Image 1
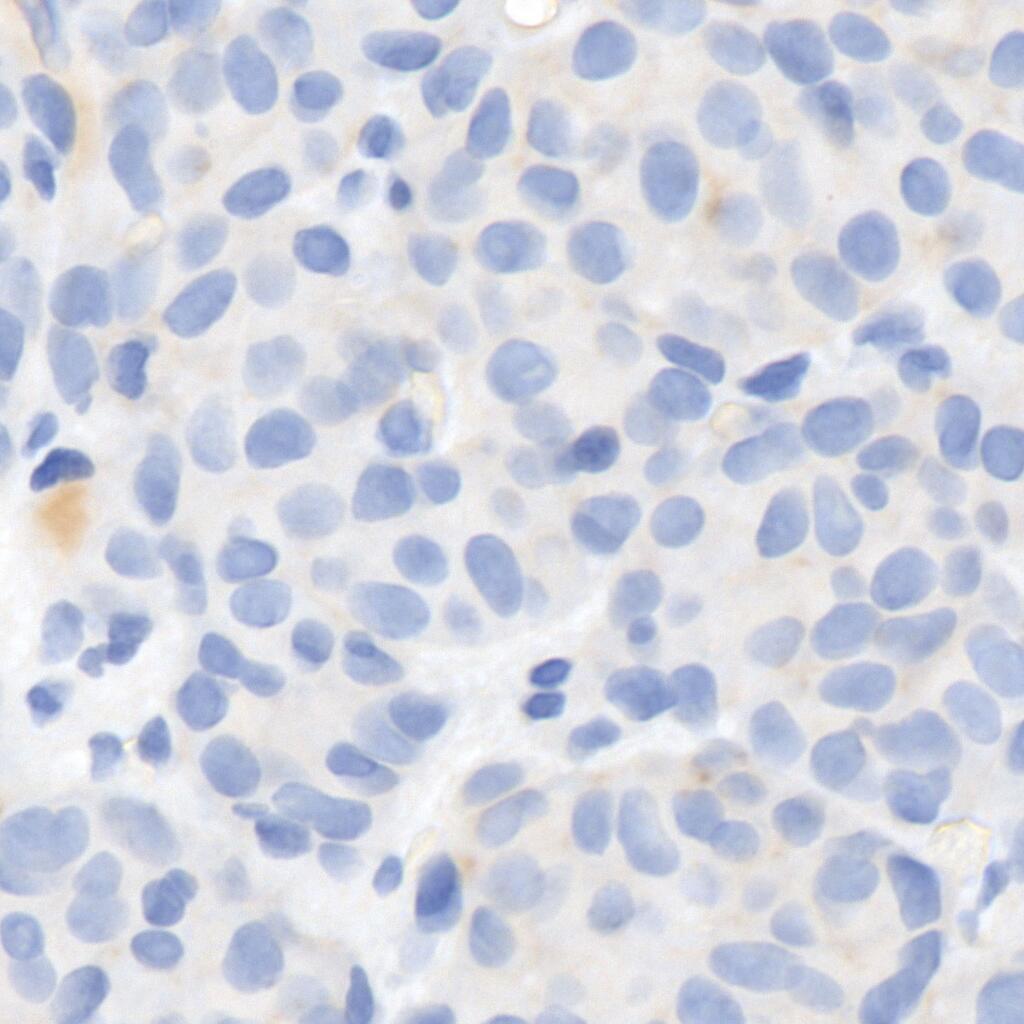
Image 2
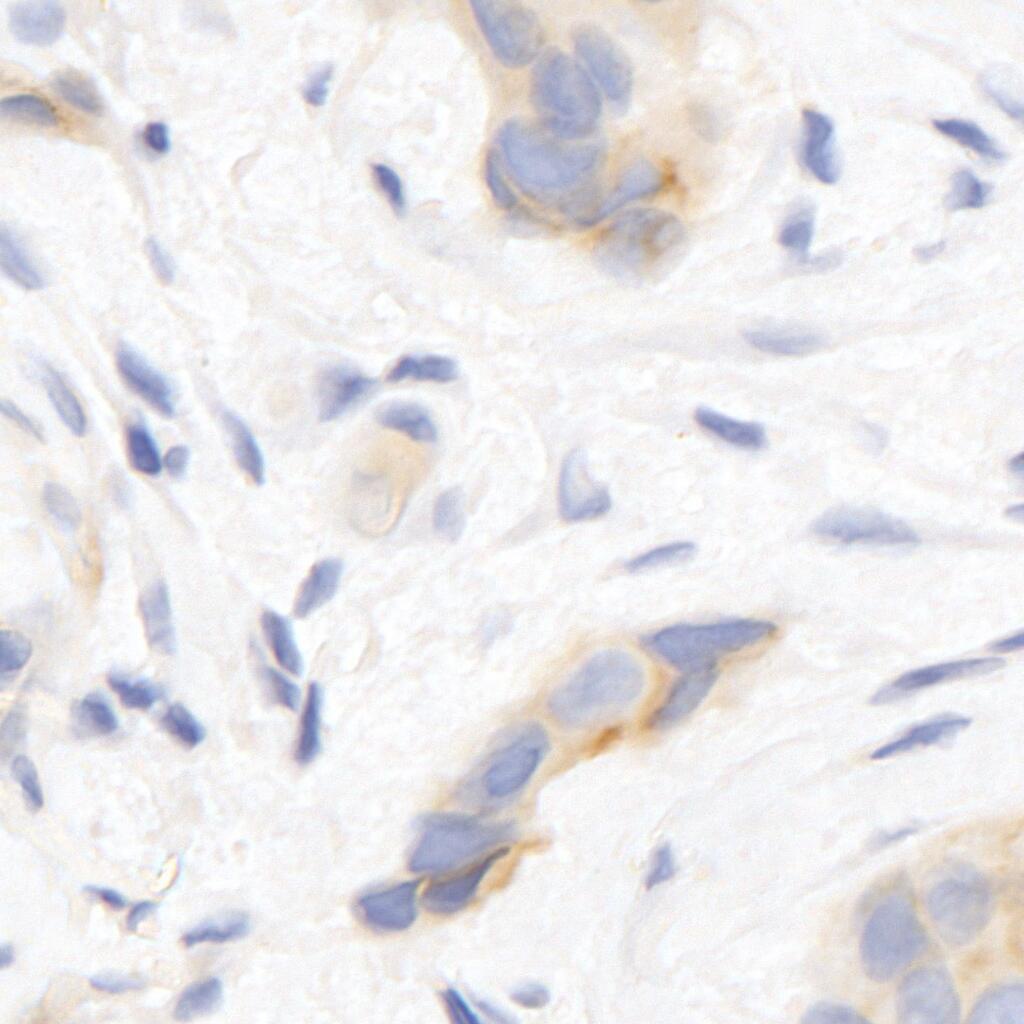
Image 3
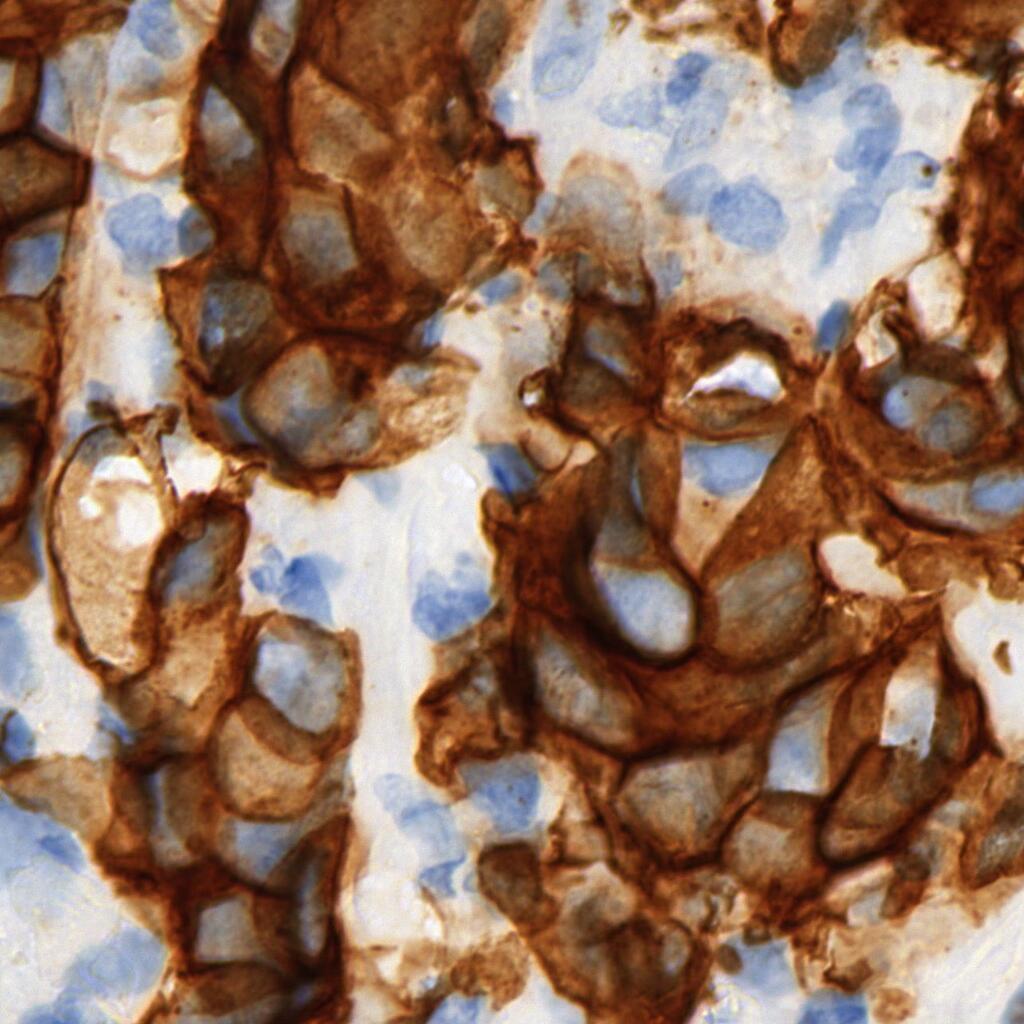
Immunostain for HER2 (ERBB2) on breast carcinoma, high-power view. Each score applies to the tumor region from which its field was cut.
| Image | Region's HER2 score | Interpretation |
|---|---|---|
| 1 | 0 | negative |
| 2 | 1+ | negative |
| 3 | 3+ | positive |